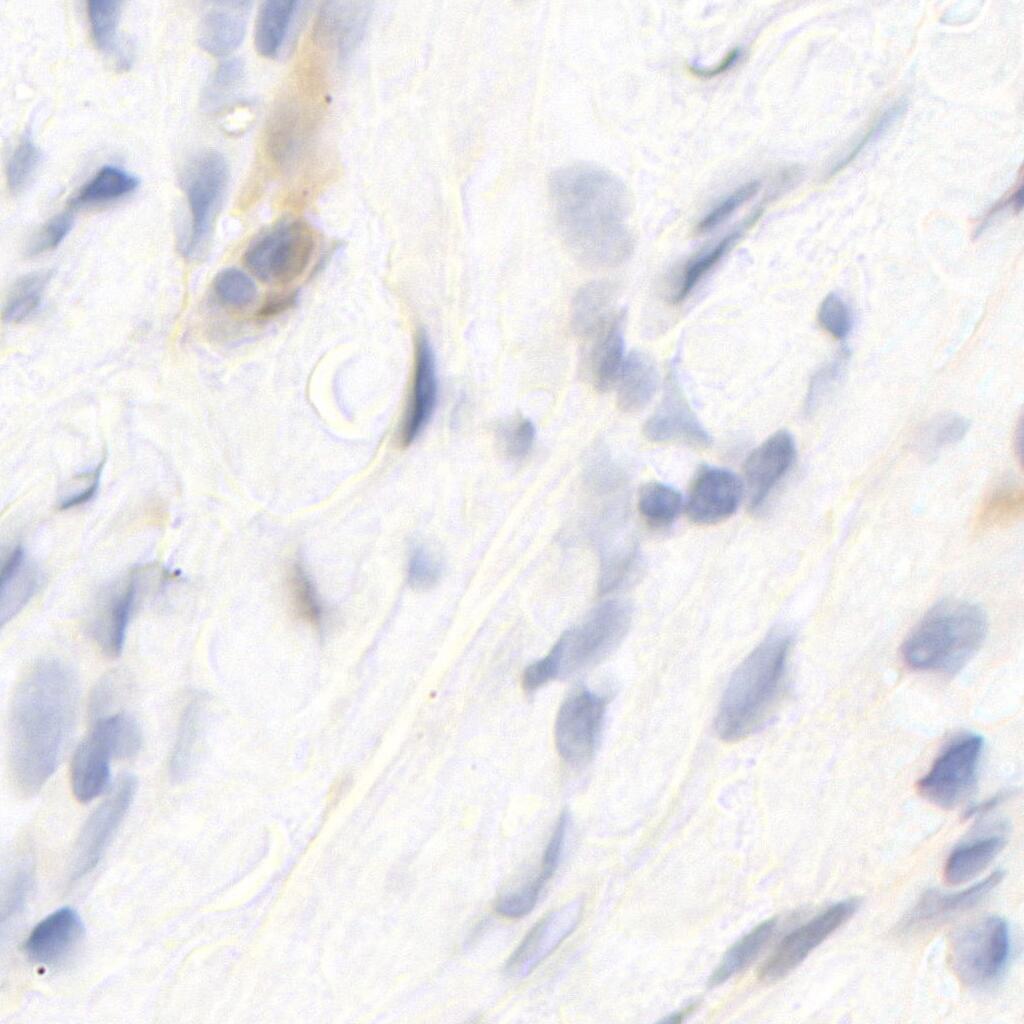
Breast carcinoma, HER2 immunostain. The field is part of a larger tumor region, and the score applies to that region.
{"region_her2_ihc_score": "0", "interpretation": "negative"}